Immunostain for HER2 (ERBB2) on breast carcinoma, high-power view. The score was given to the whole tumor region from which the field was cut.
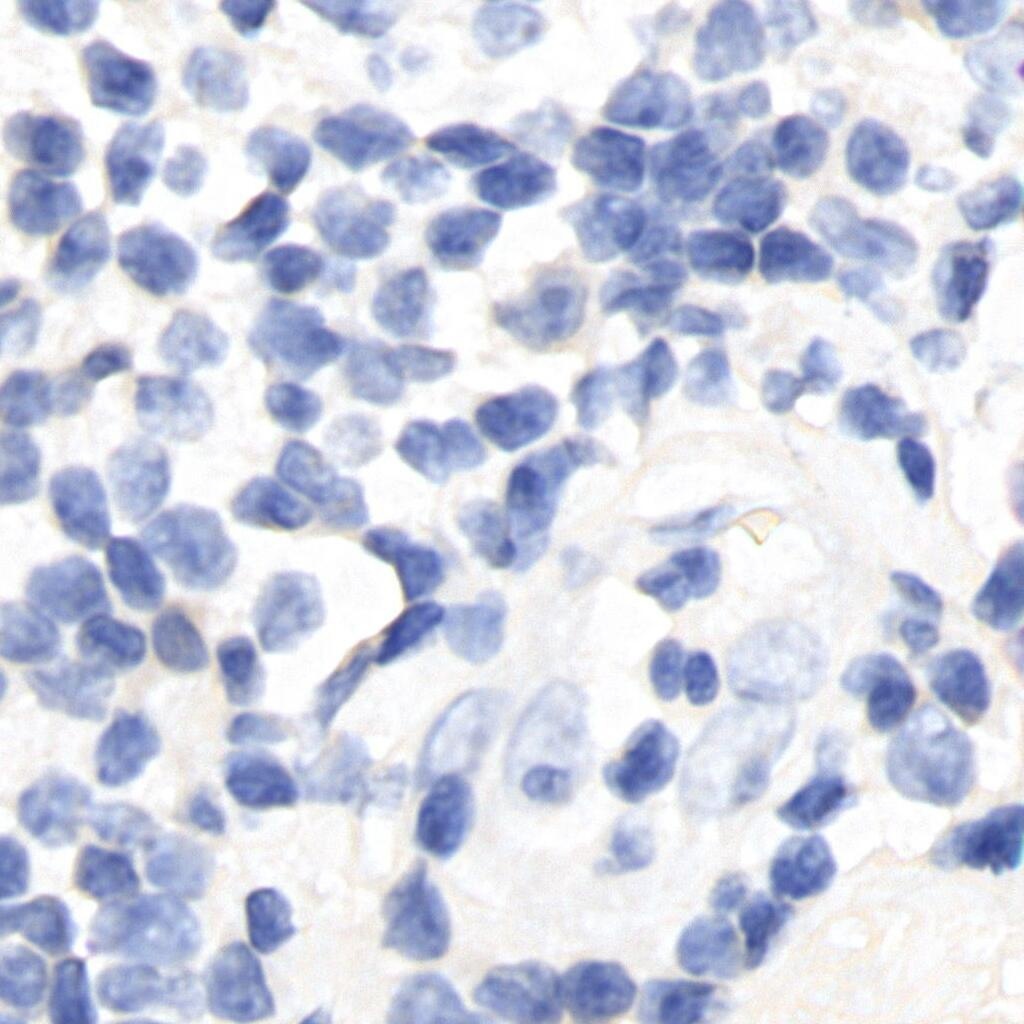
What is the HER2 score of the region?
HER2 score of the region: 0, negative.